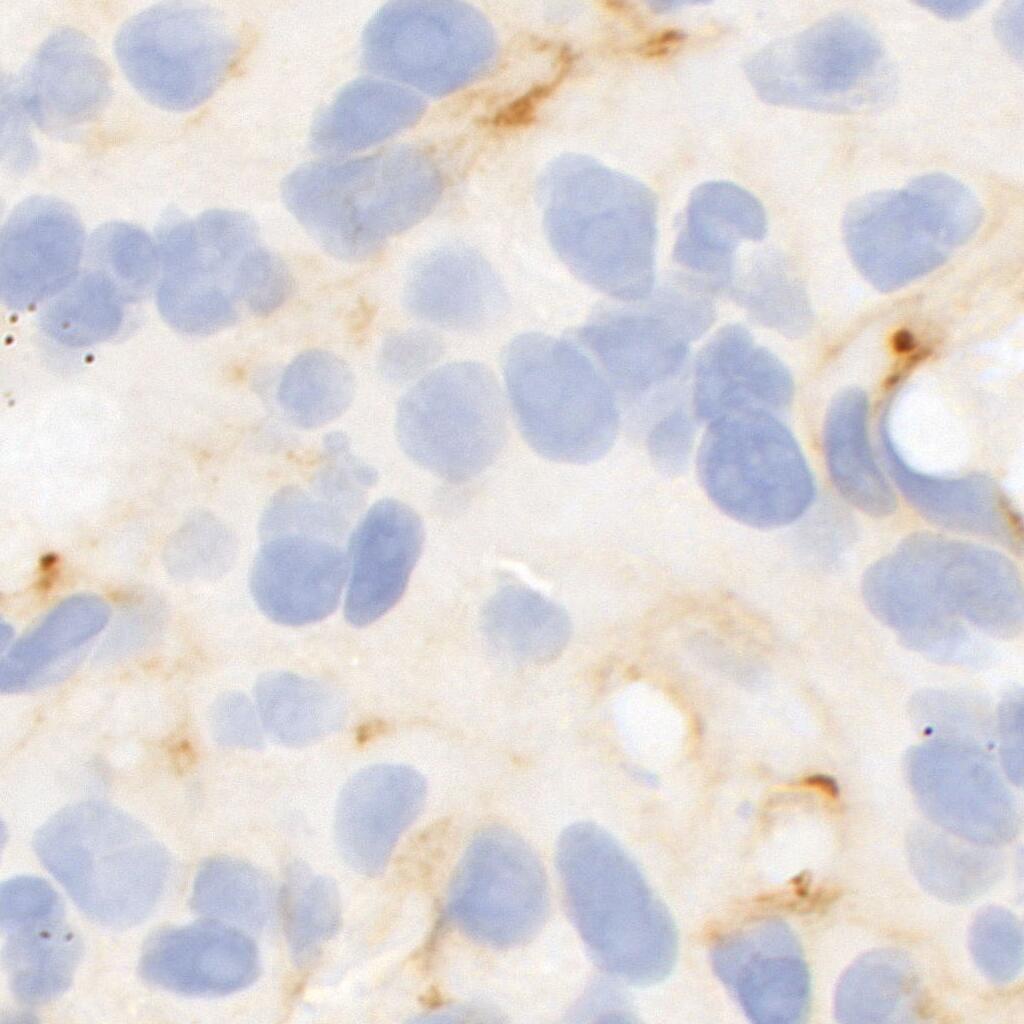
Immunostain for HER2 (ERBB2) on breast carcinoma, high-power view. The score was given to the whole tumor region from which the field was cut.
The region scores 1+, which is negative.